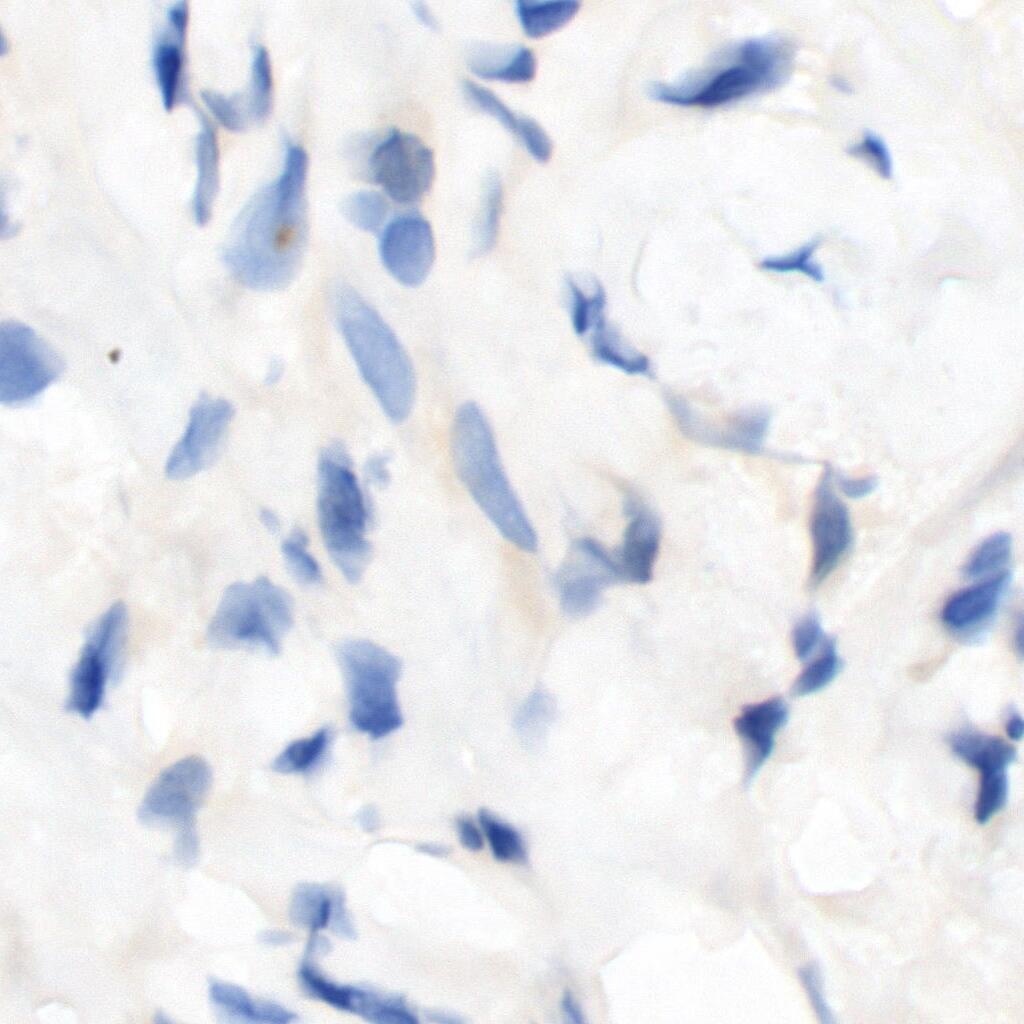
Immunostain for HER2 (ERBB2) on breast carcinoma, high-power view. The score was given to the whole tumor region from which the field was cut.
IHC score of the tumor region: 0
Interpretation: negative